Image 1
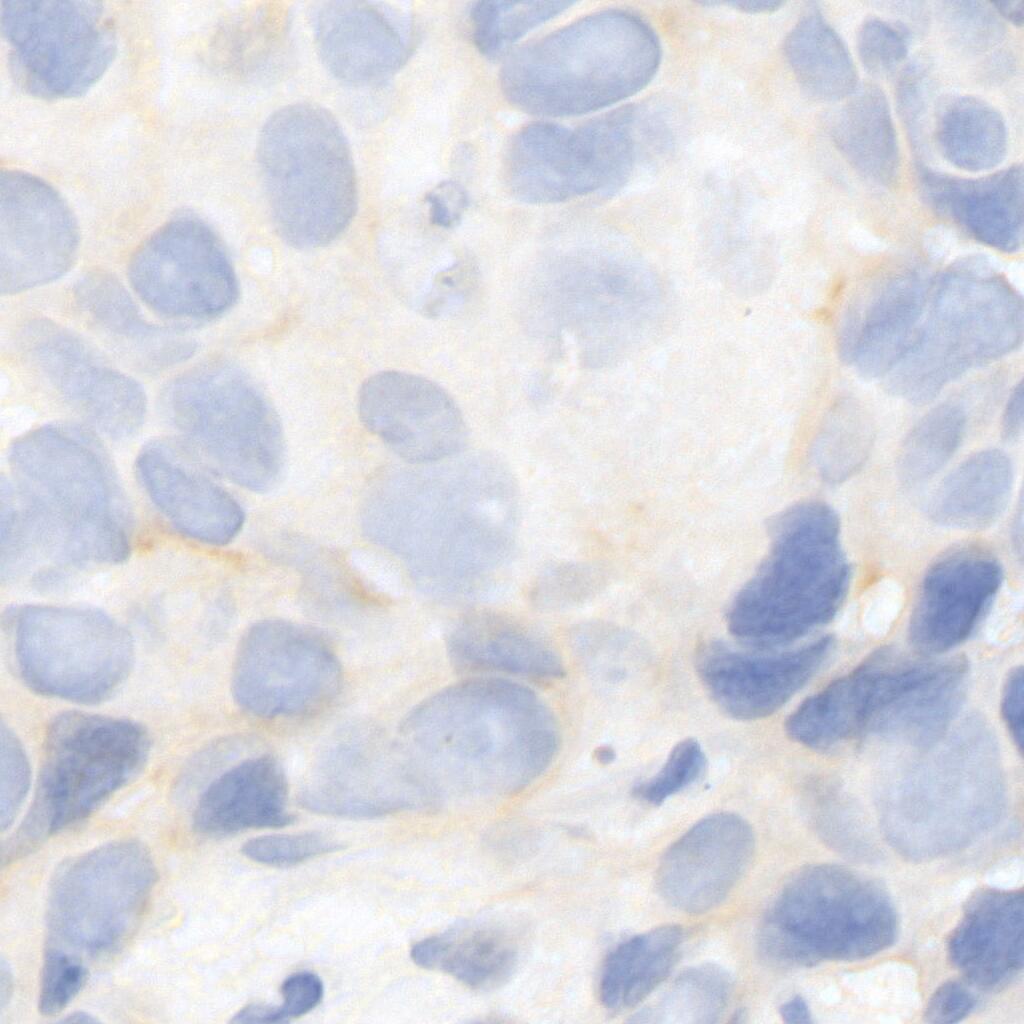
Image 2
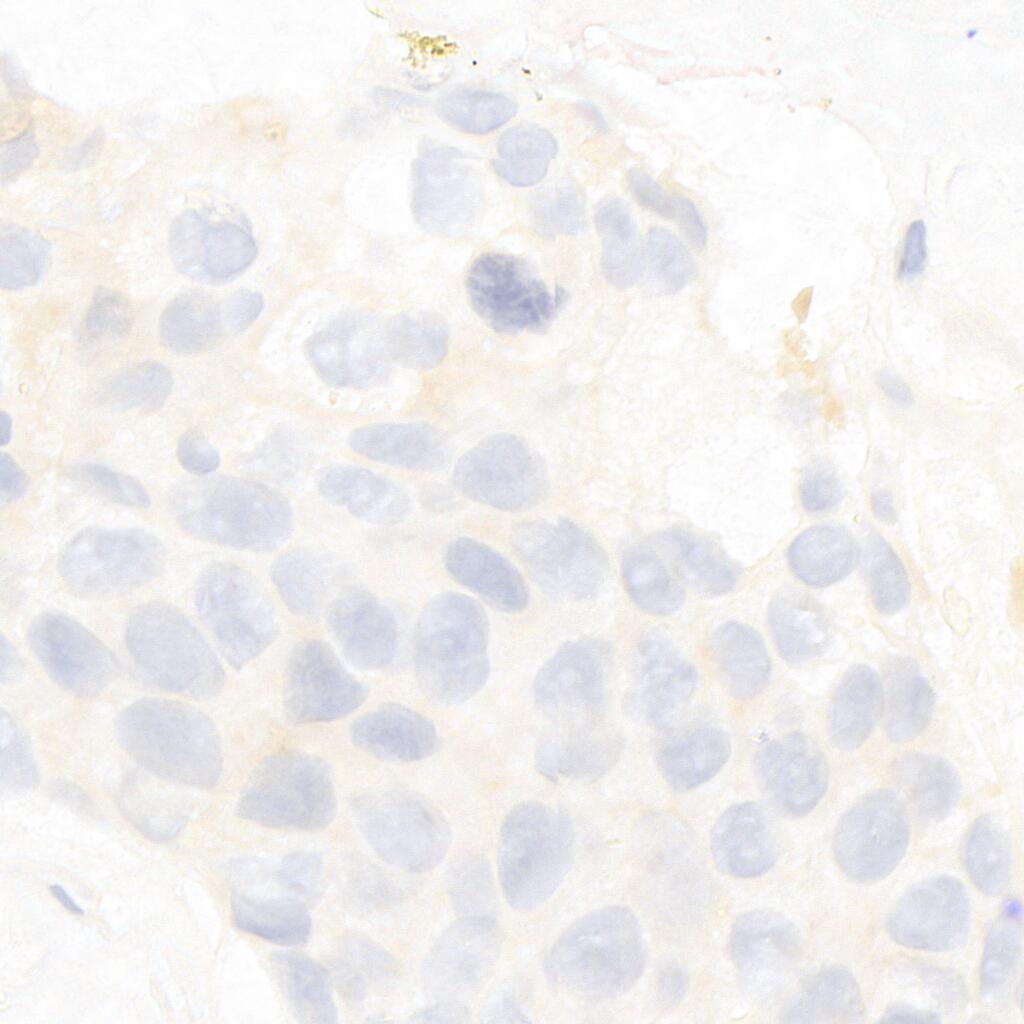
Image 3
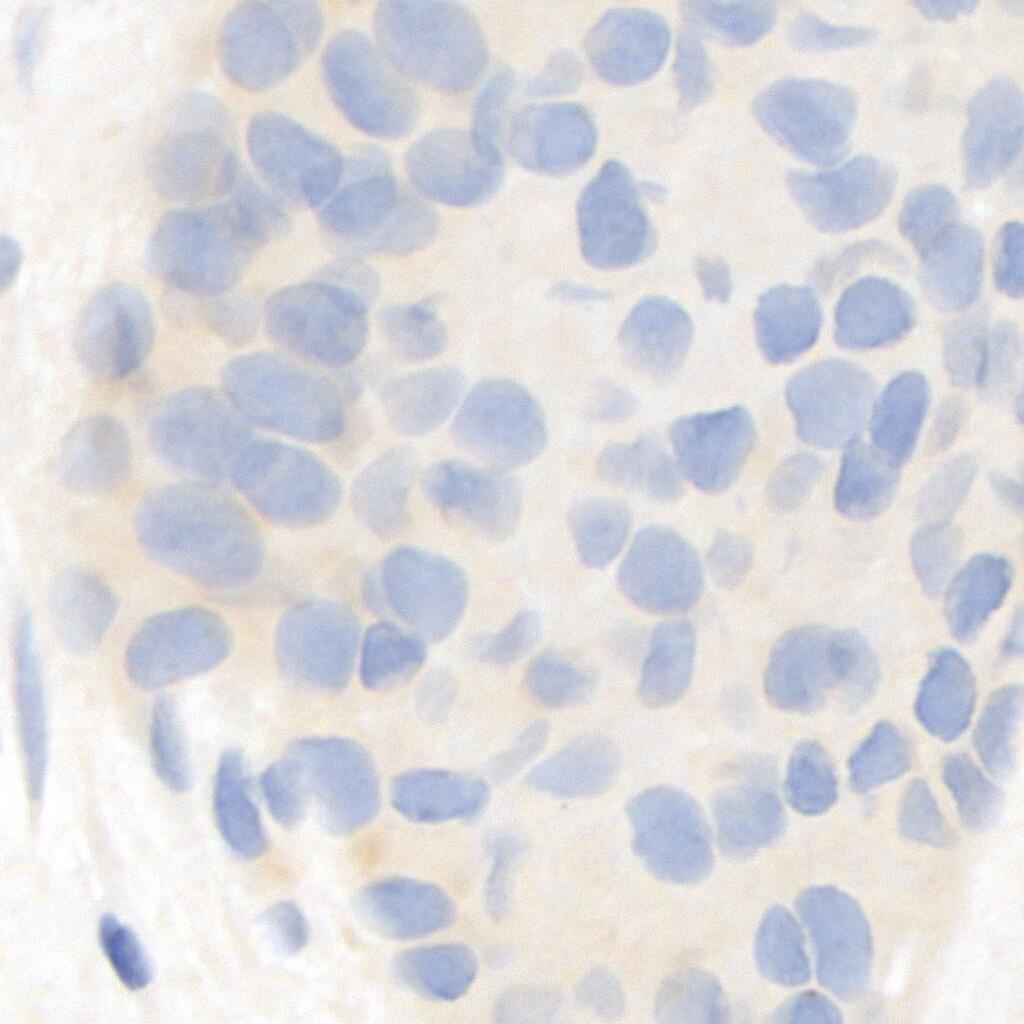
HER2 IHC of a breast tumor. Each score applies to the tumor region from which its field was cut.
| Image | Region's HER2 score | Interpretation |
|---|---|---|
| 1 | 0 | negative |
| 2 | 0 | negative |
| 3 | 0 | negative |